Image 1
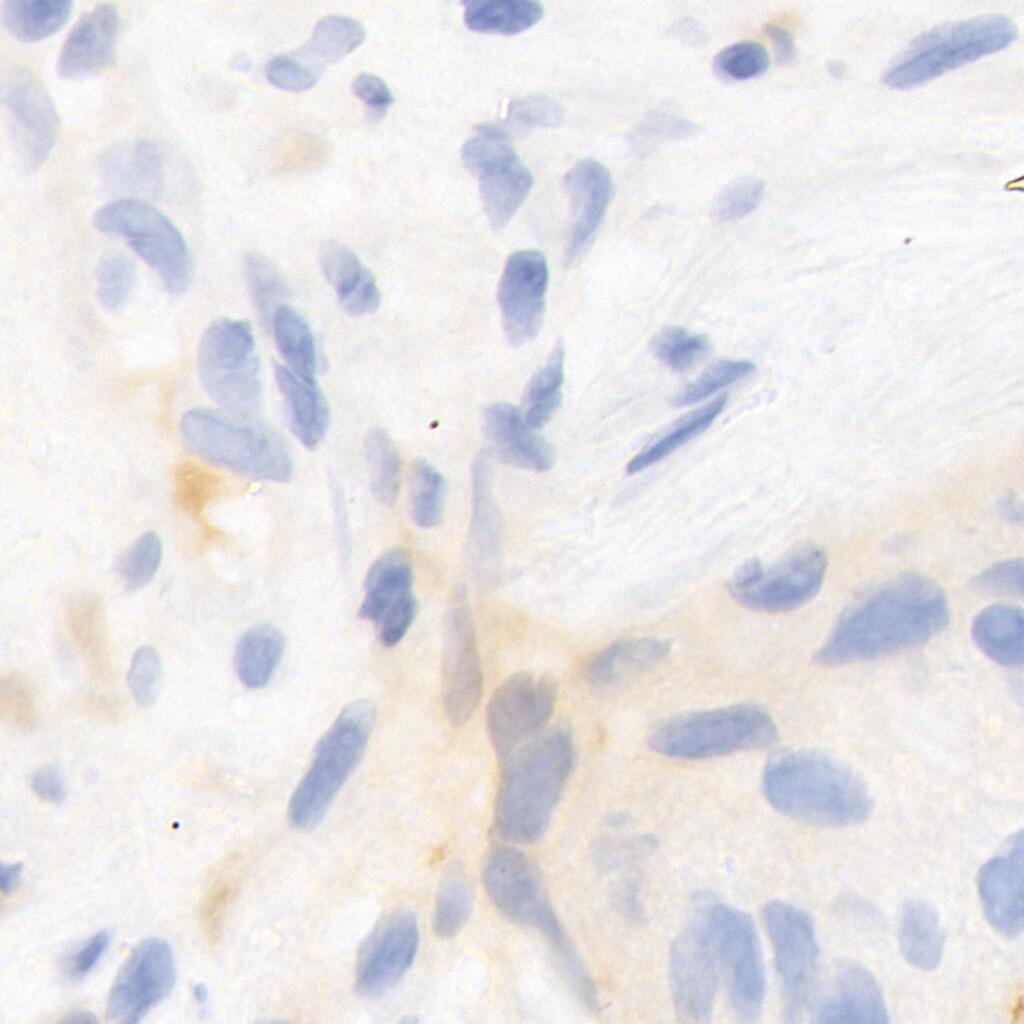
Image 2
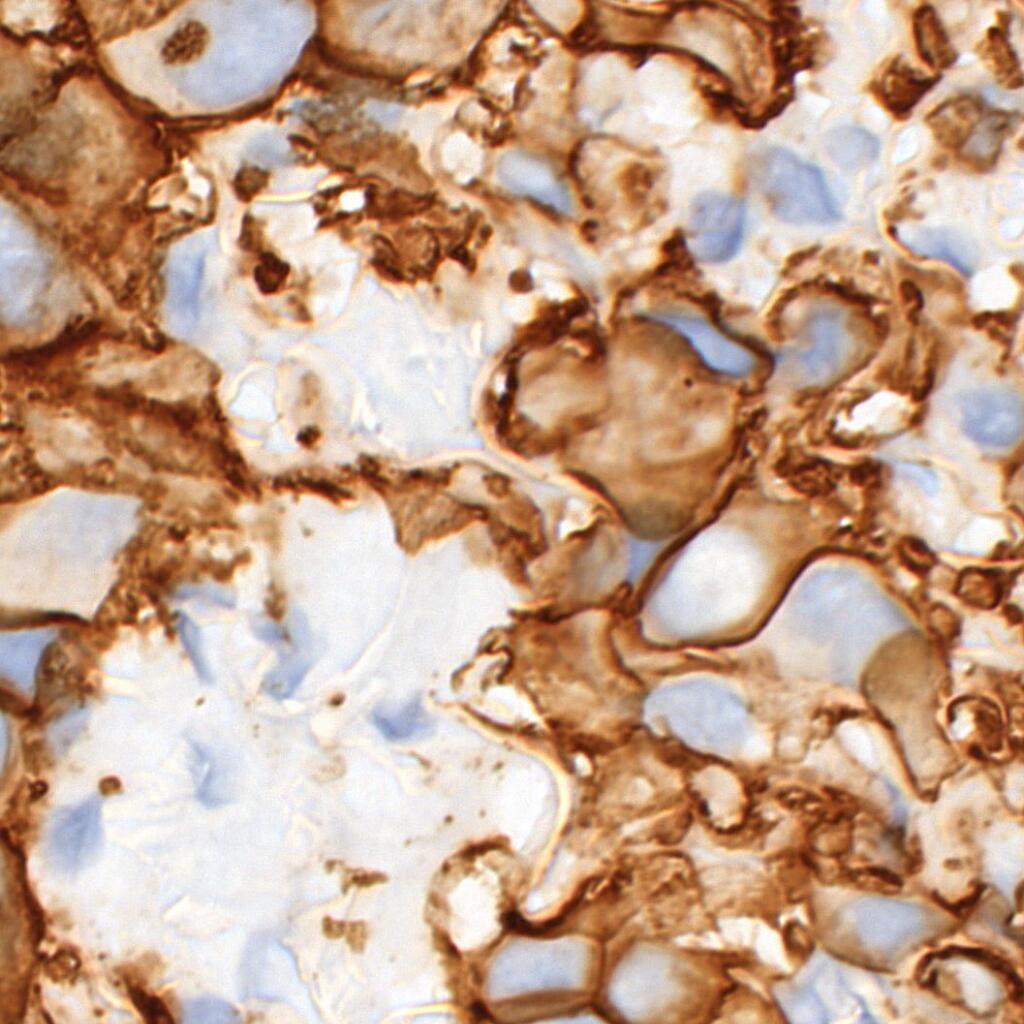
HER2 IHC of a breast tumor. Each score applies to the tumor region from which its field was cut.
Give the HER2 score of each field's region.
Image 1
Region's HER2 IHC score: 0 (negative).
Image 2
The region scores 3+, which is positive.